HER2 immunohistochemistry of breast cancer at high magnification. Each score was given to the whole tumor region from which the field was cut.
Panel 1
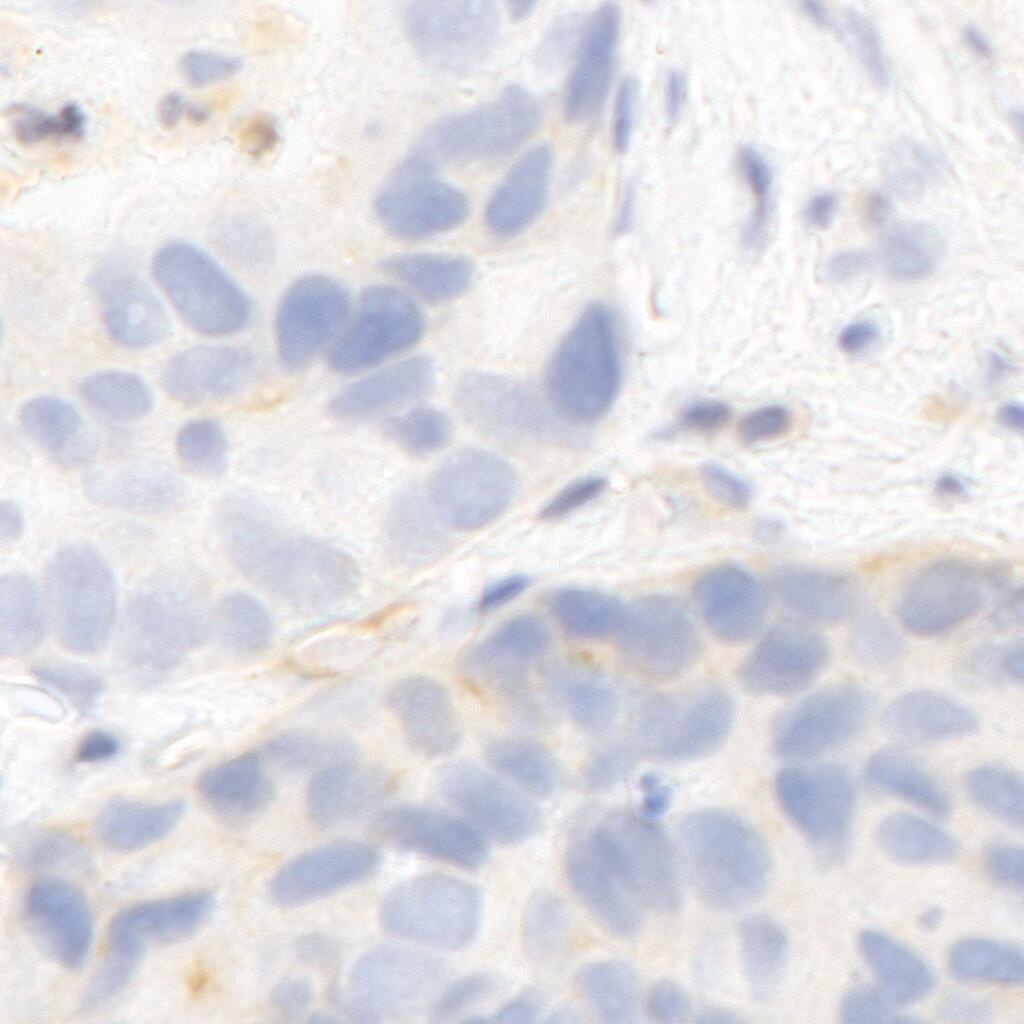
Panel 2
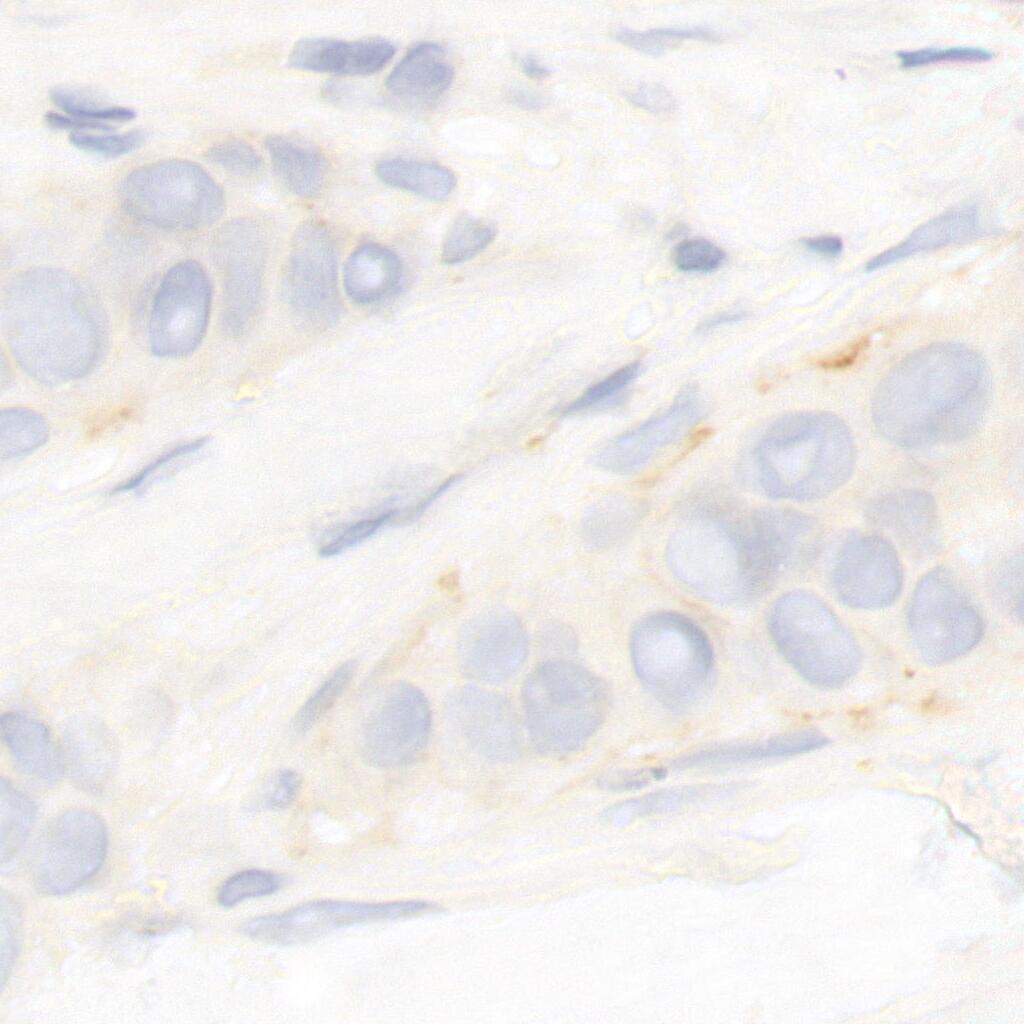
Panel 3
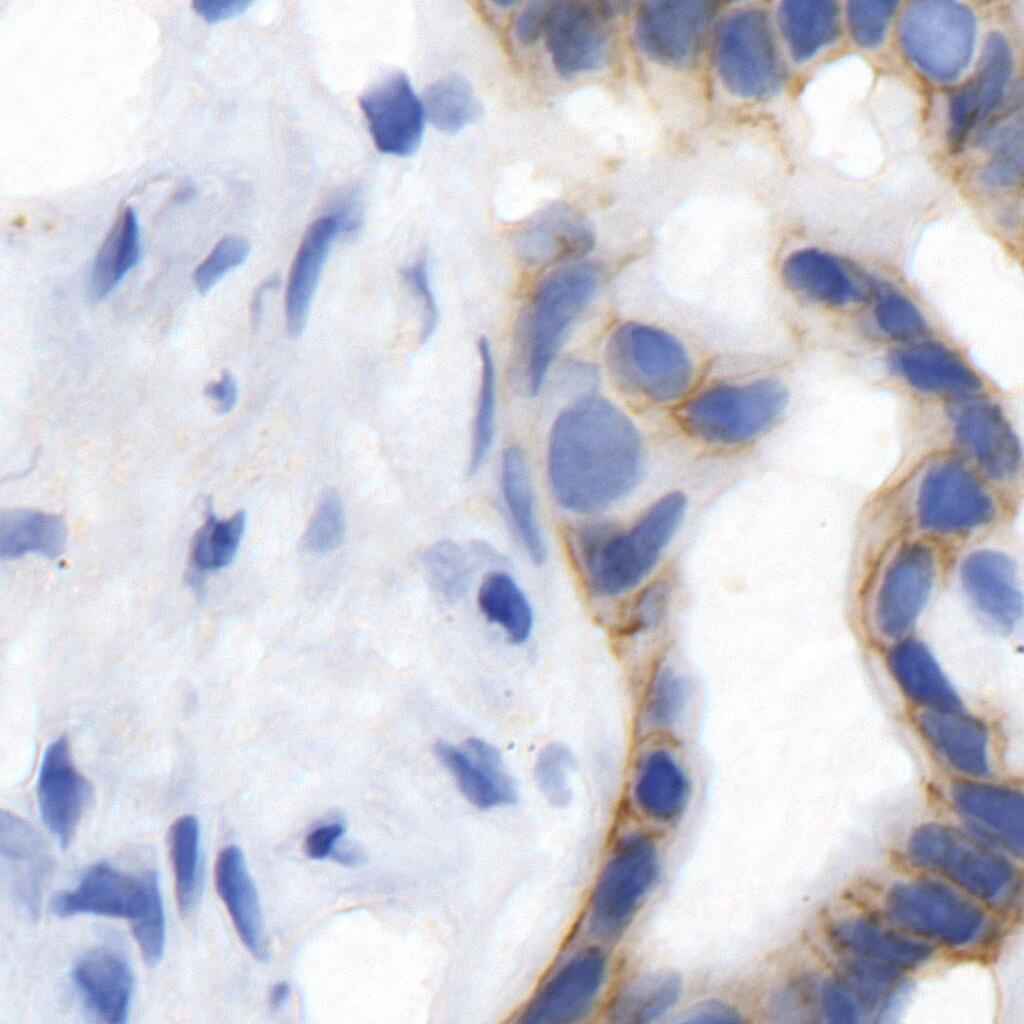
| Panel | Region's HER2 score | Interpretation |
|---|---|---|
| 1 | 0 | negative |
| 2 | 0 | negative |
| 3 | 1+ | negative |